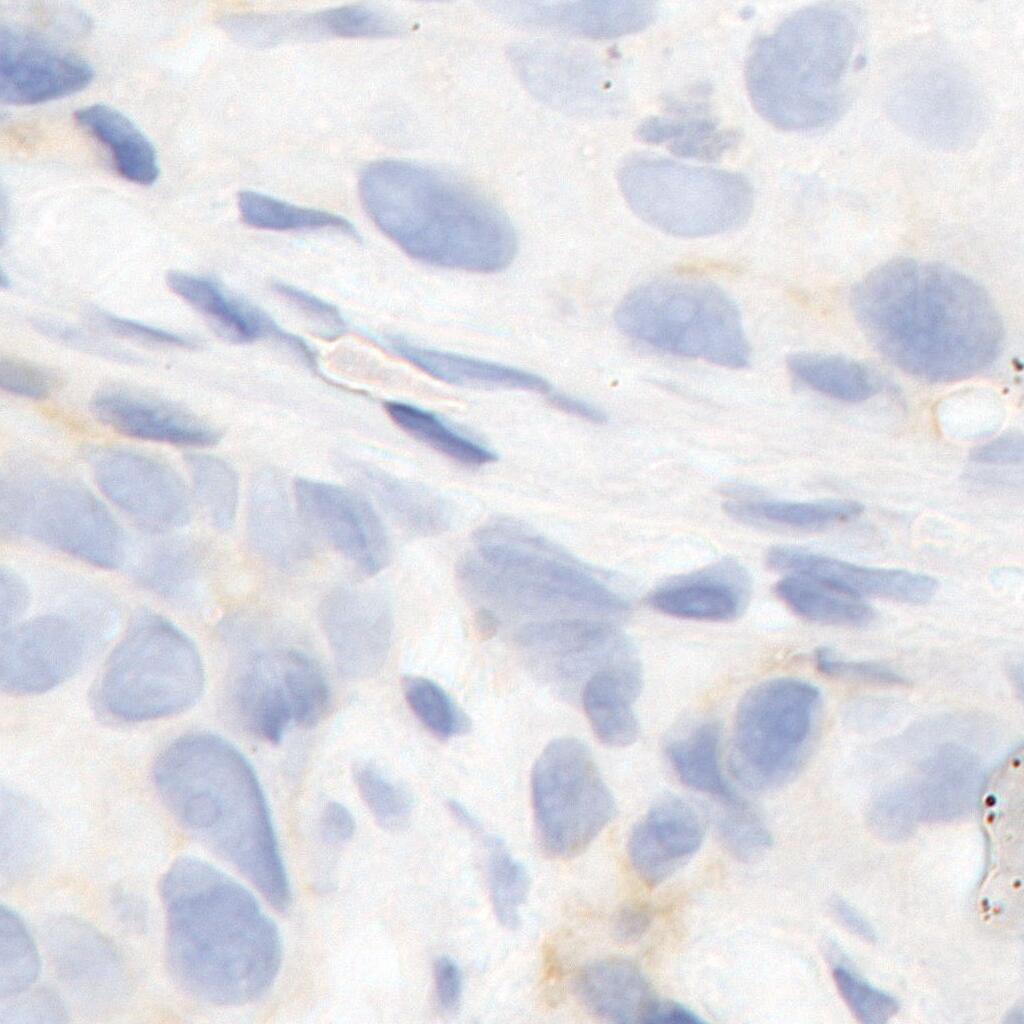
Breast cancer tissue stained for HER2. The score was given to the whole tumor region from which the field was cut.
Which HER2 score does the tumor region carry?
The region is negative for HER2 by immunohistochemistry (score 0).